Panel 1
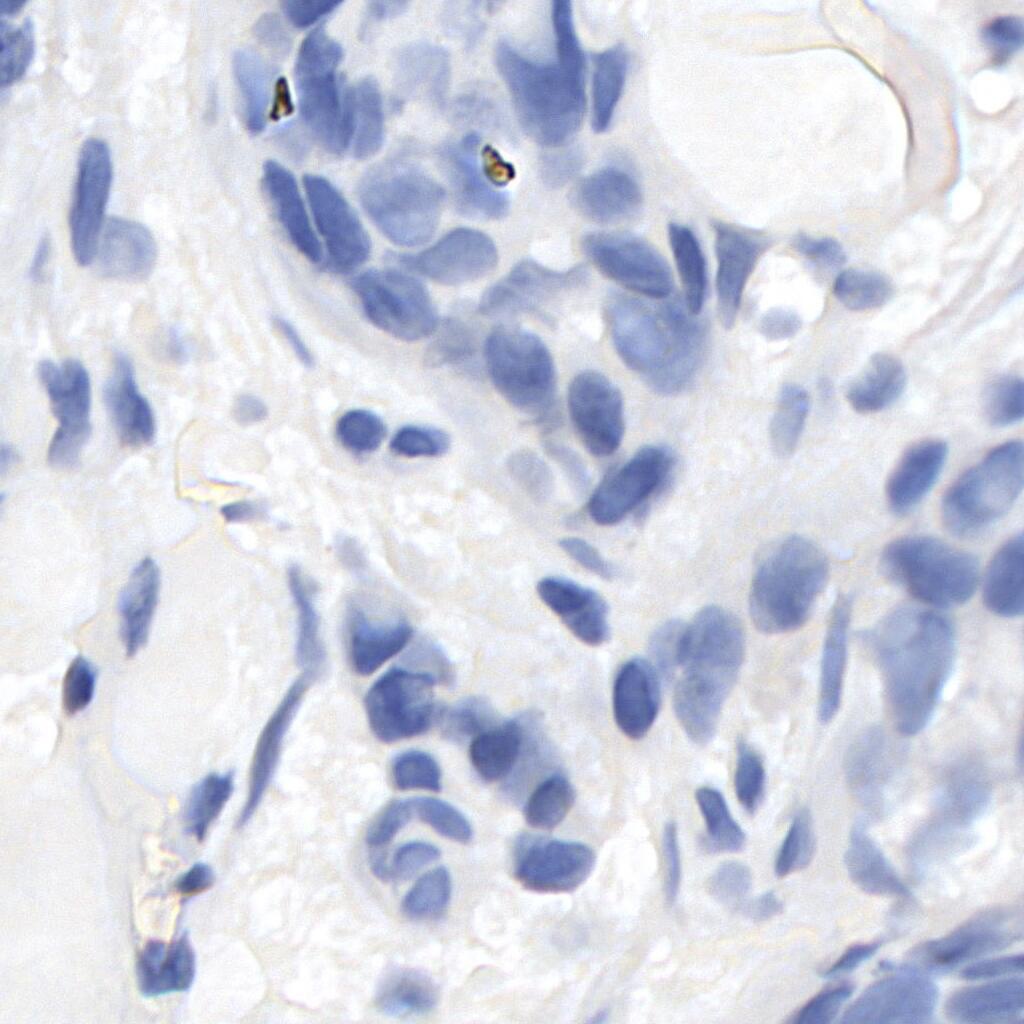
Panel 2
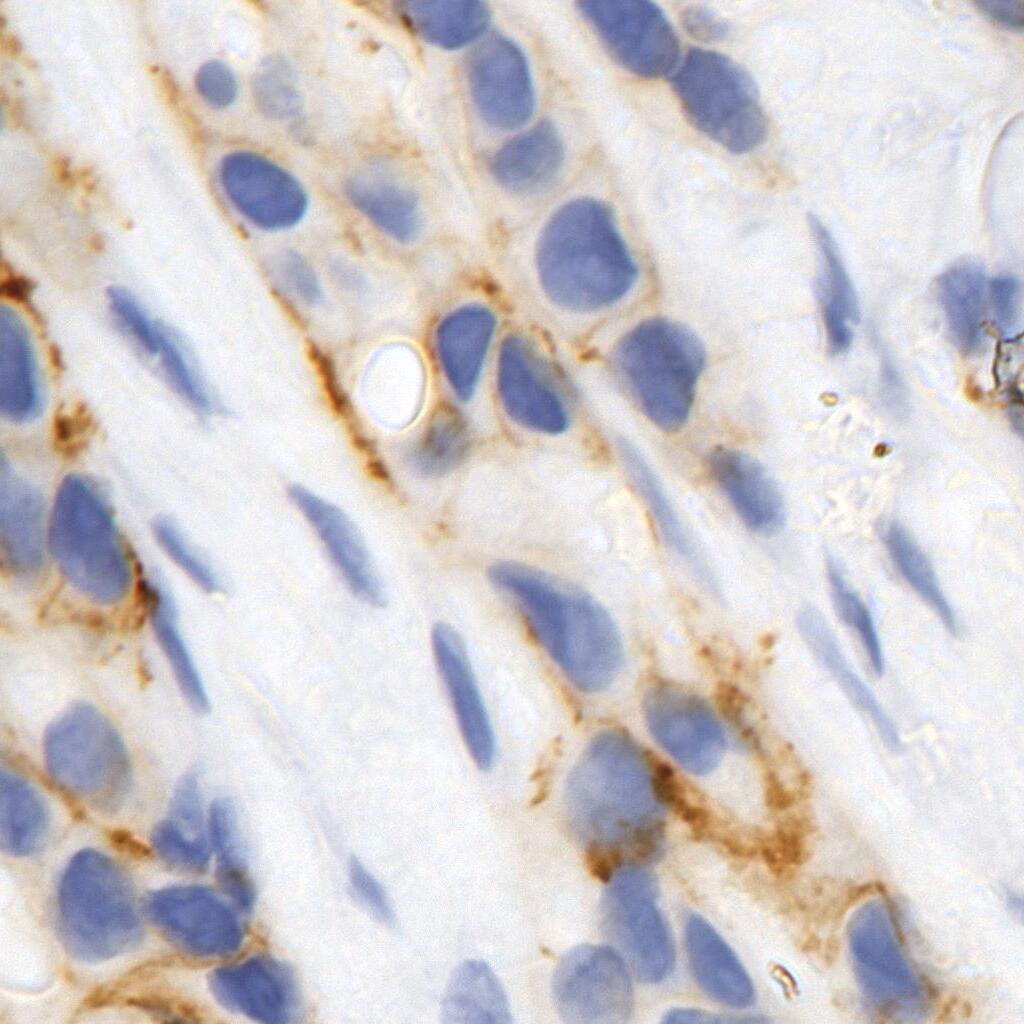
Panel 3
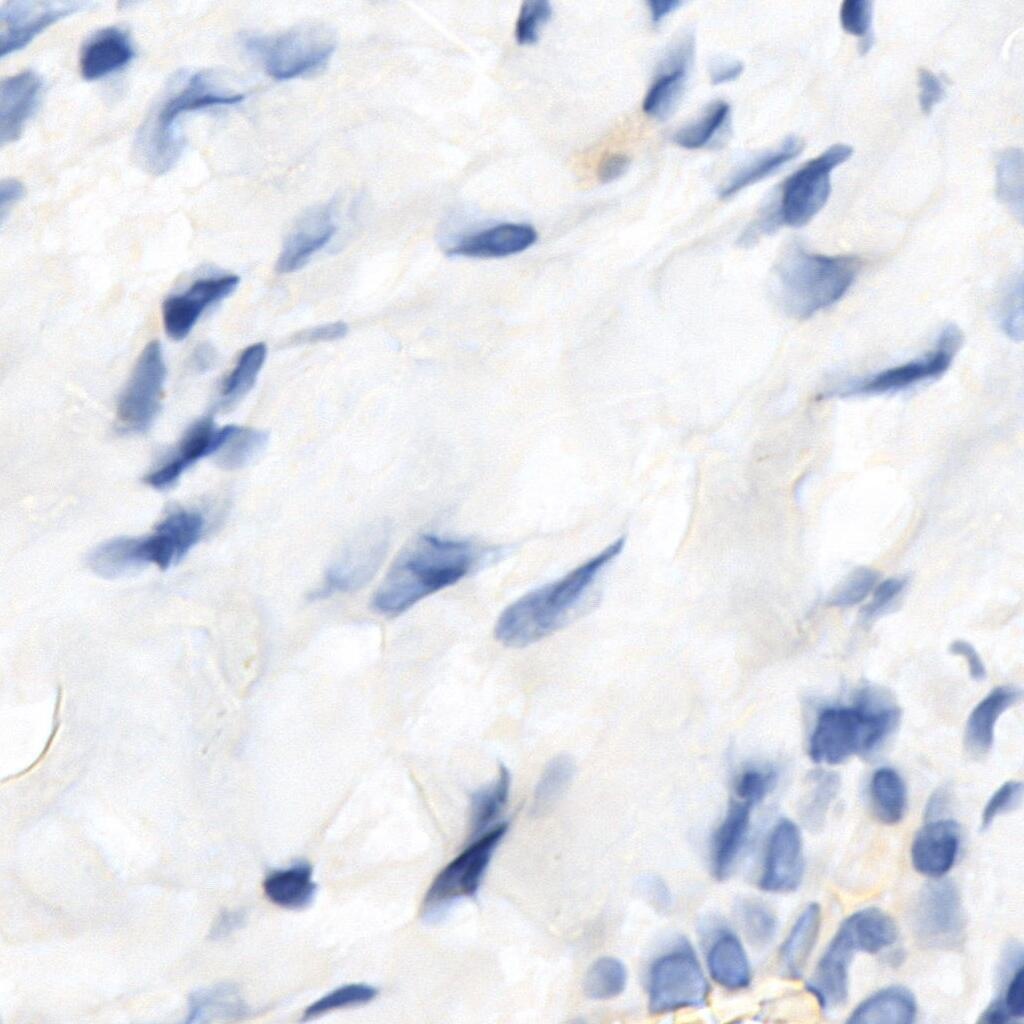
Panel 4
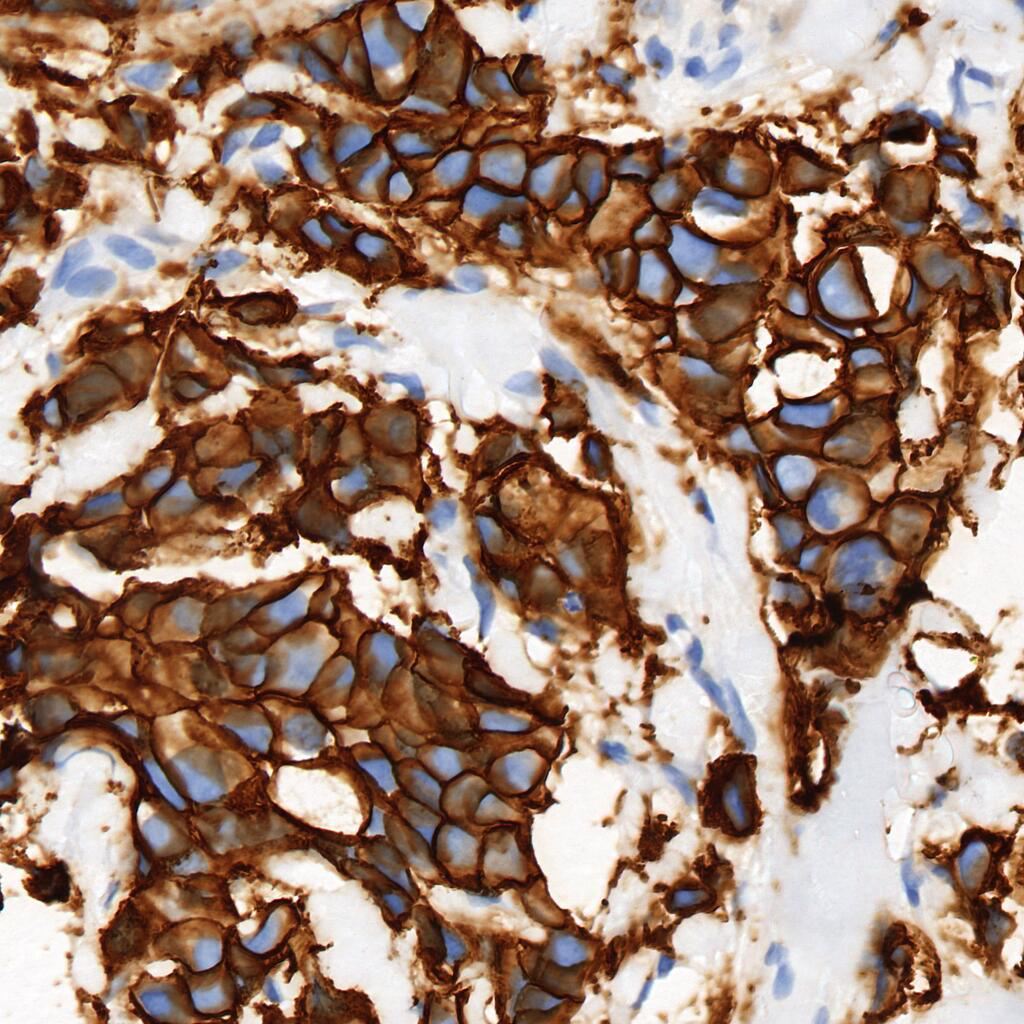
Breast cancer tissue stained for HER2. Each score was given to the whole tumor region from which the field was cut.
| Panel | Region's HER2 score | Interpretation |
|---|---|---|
| 1 | 0 | negative |
| 2 | 1+ | negative |
| 3 | 0 | negative |
| 4 | 3+ | positive |